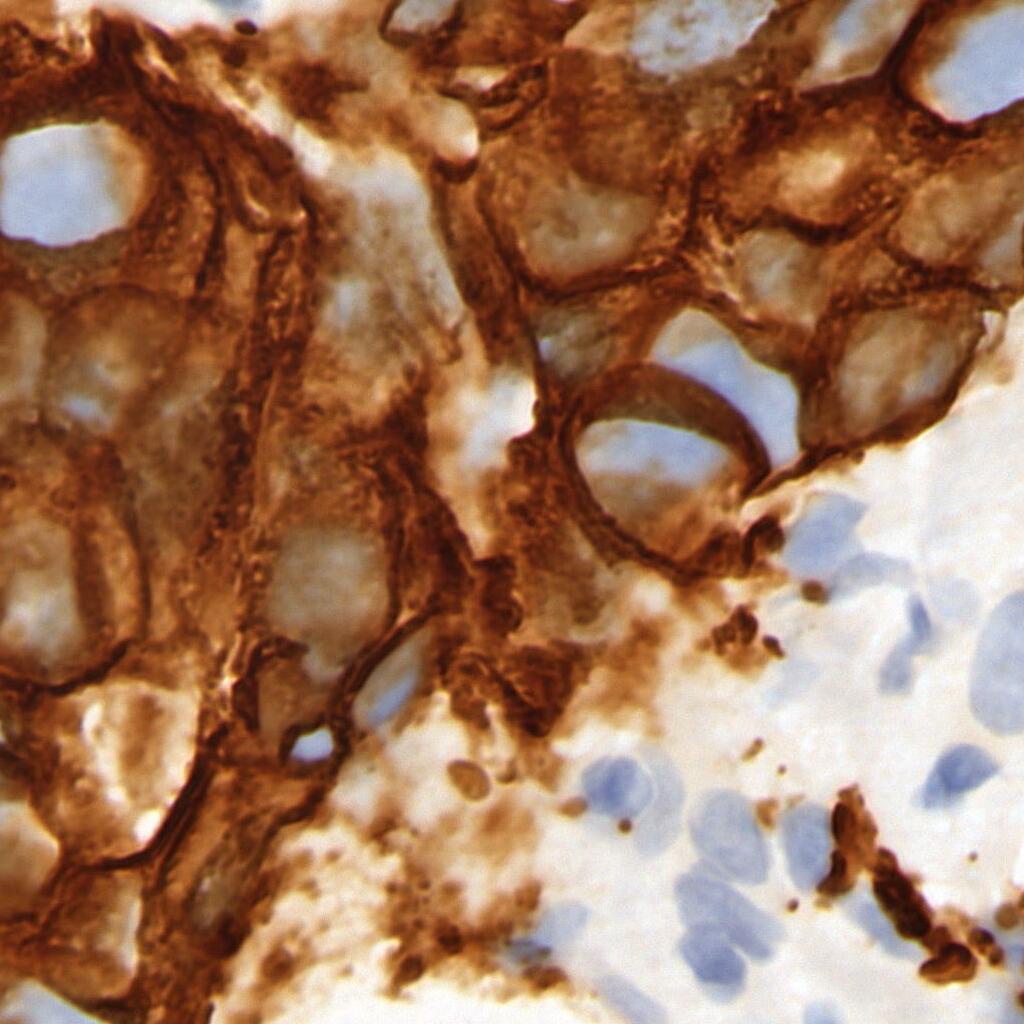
HER2 immunohistochemistry of breast cancer at high magnification.
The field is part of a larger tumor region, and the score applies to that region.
{"region_her2_ihc_score": "3+", "interpretation": "positive"}